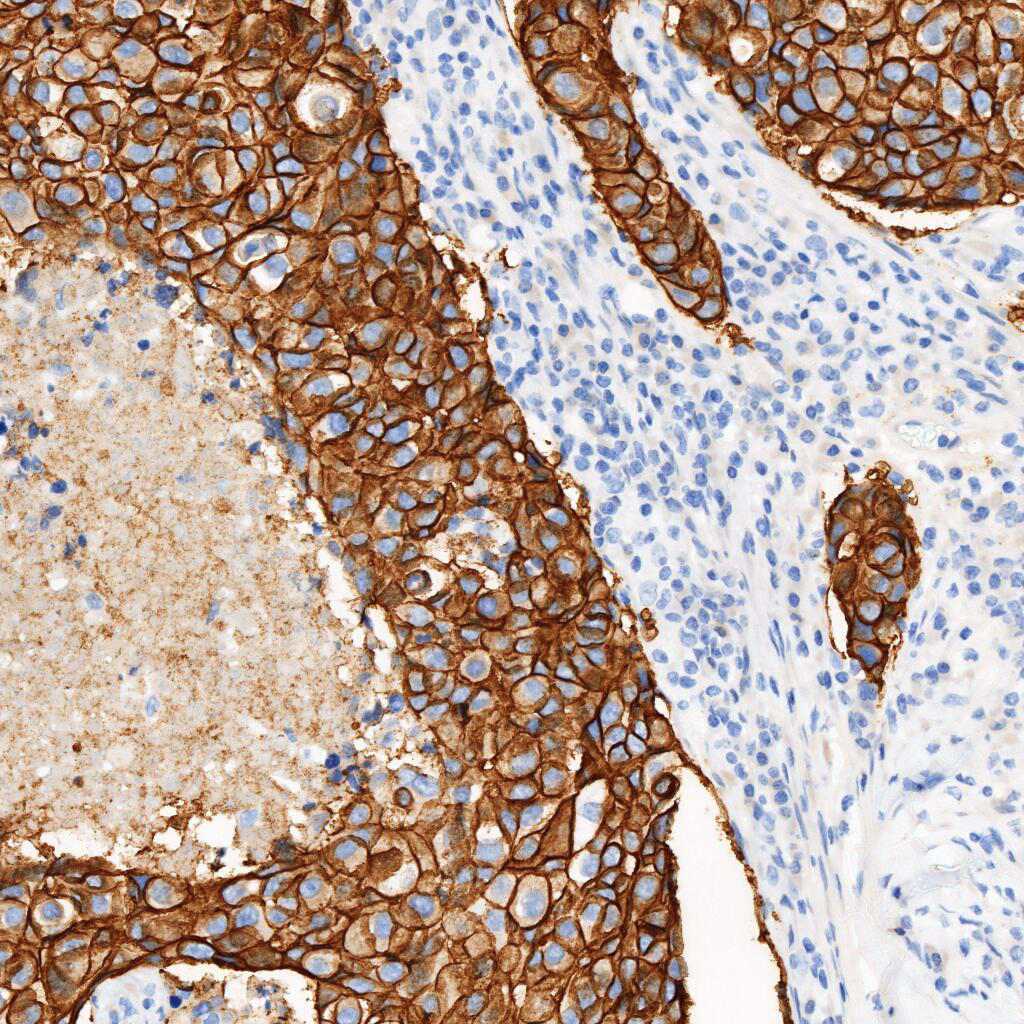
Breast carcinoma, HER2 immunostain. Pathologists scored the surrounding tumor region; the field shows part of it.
Region's HER2 IHC score: 3+
Interpretation: positive